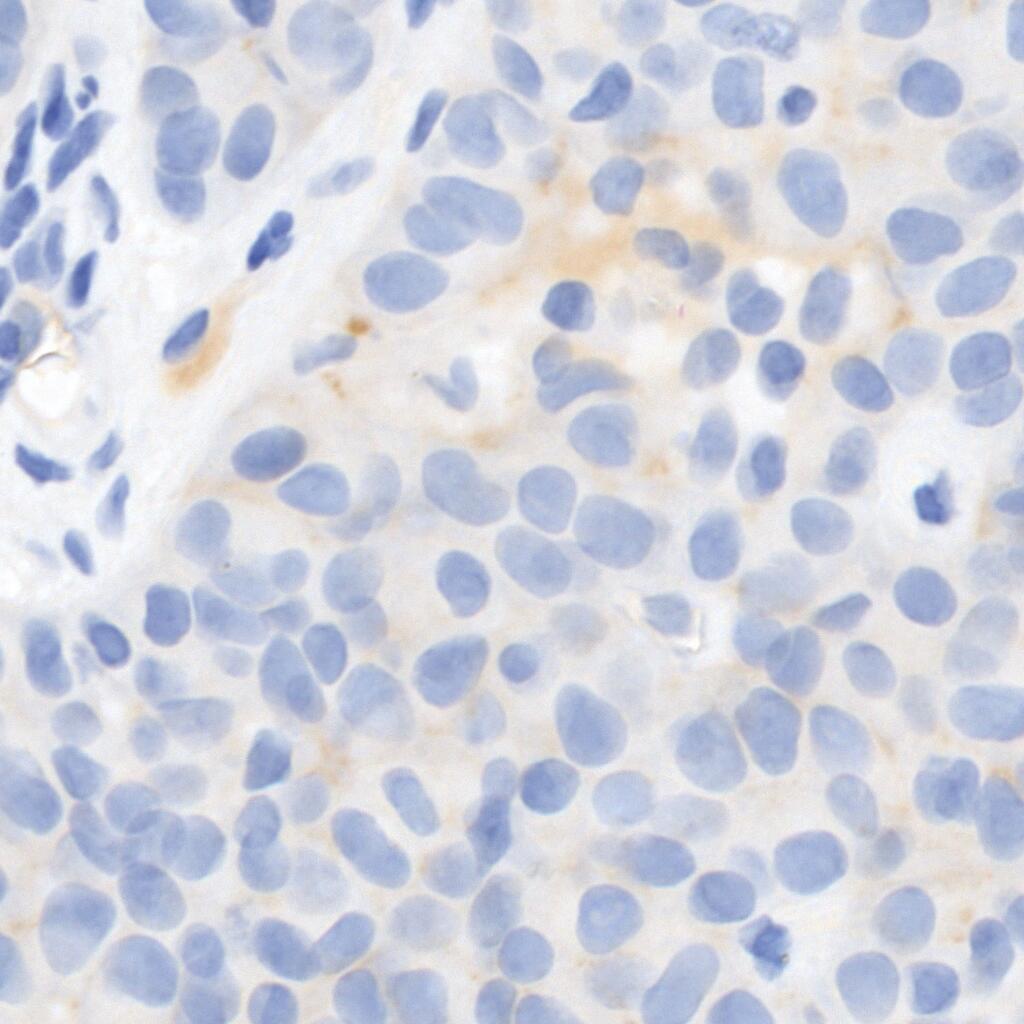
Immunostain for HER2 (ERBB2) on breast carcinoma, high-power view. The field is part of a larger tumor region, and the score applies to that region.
The region is negative for HER2 by immunohistochemistry (score 0).